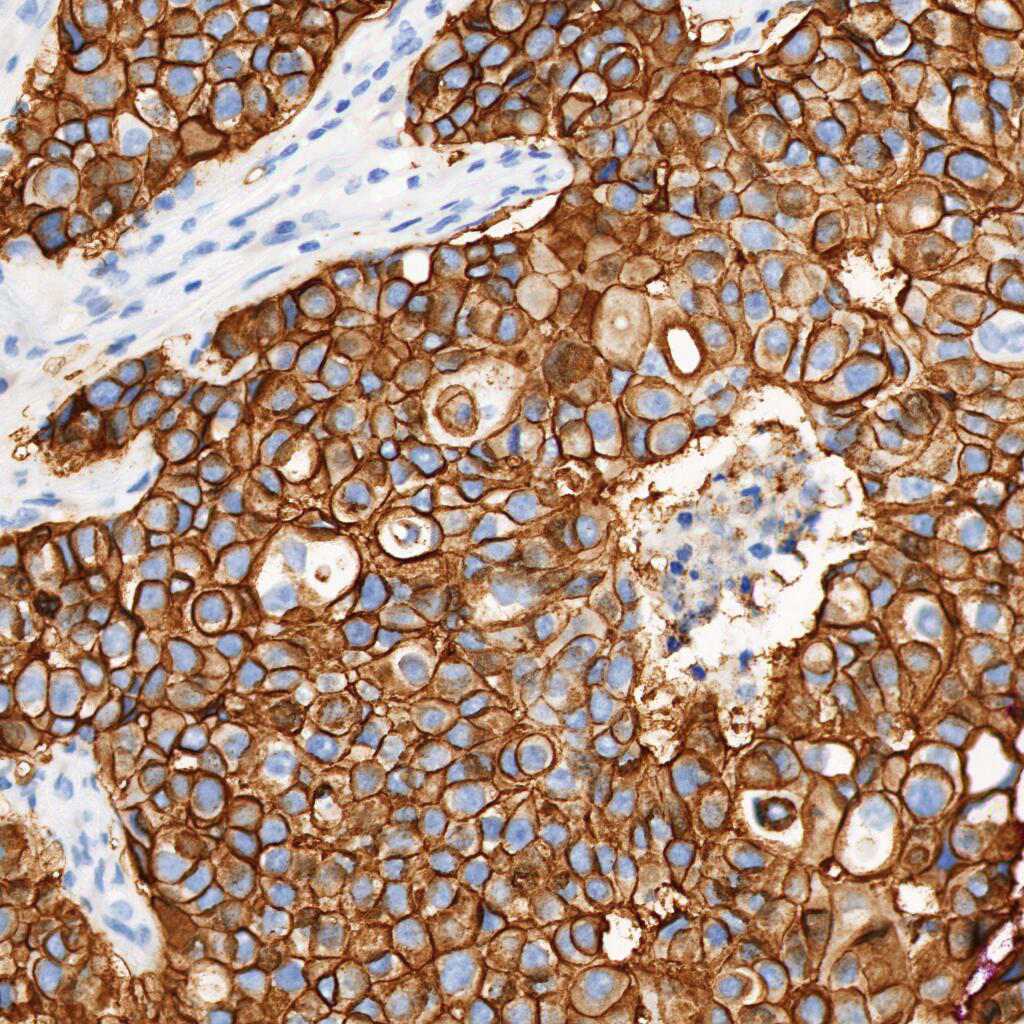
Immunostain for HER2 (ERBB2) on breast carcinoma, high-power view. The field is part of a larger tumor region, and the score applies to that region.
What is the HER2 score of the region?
The region scores 3+, a score defined as strong, complete circumferential membrane staining in more than 10% of tumor cells. The result is positive.